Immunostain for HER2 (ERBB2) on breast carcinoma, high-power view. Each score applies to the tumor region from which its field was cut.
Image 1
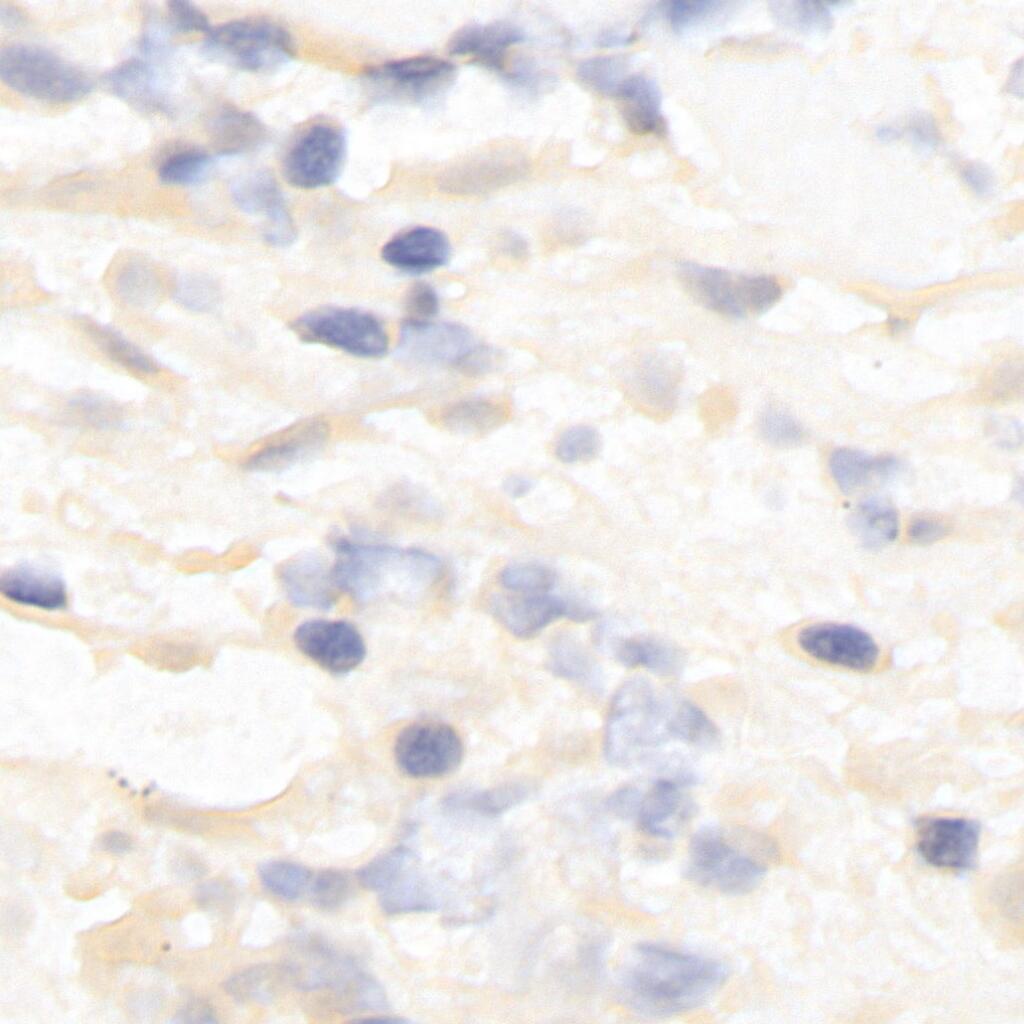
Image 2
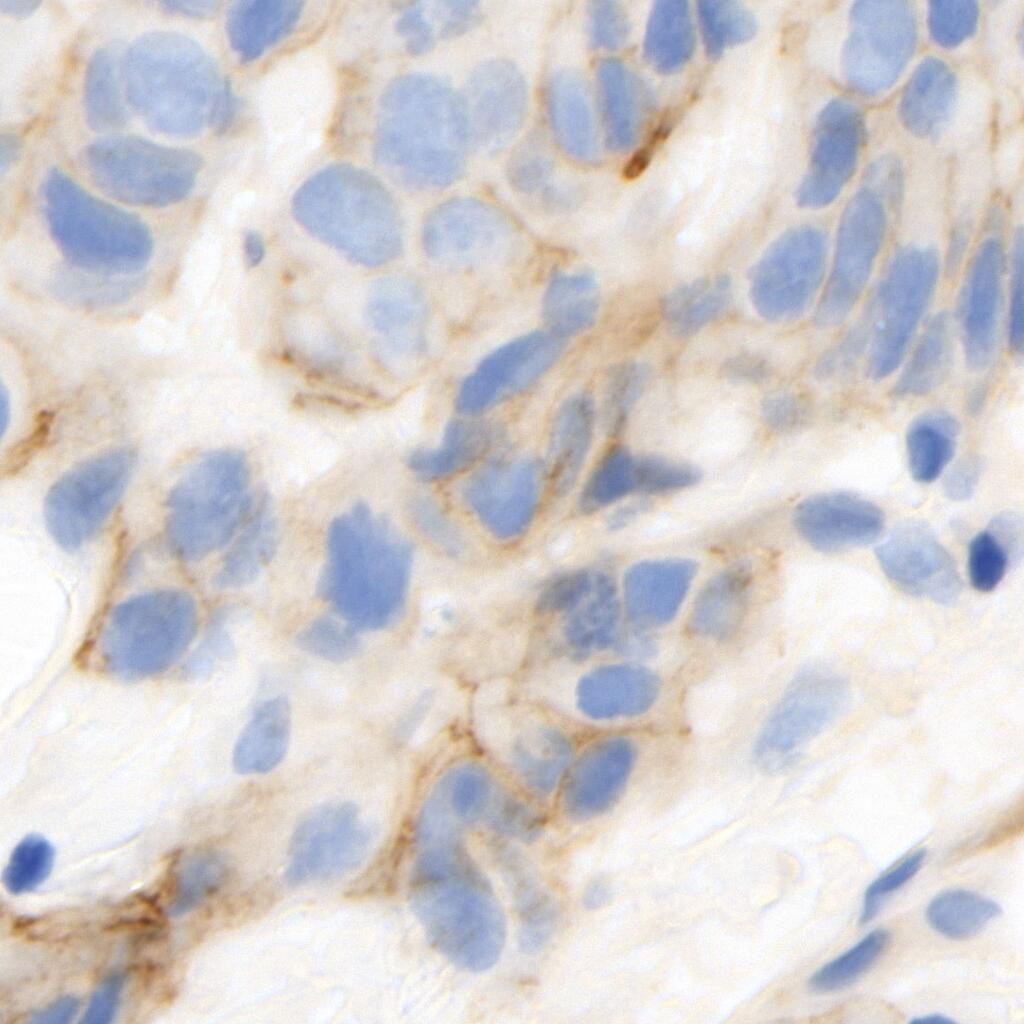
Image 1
HER2 score of the region: 0, negative.
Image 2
The region scores 1+, a score defined as faint or weak, incomplete membrane staining. The result is negative.